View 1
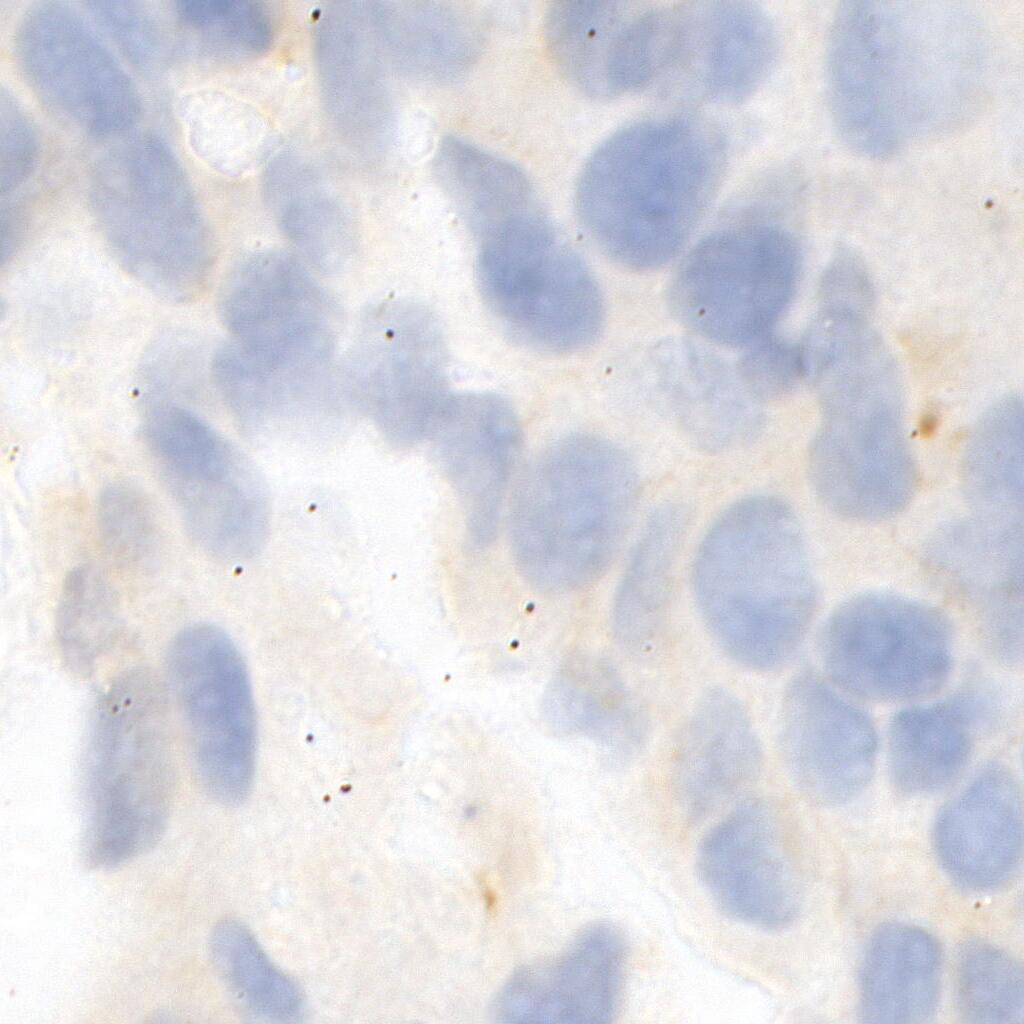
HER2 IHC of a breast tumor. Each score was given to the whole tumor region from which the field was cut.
The region is negative for HER2 by immunohistochemistry (score 0).
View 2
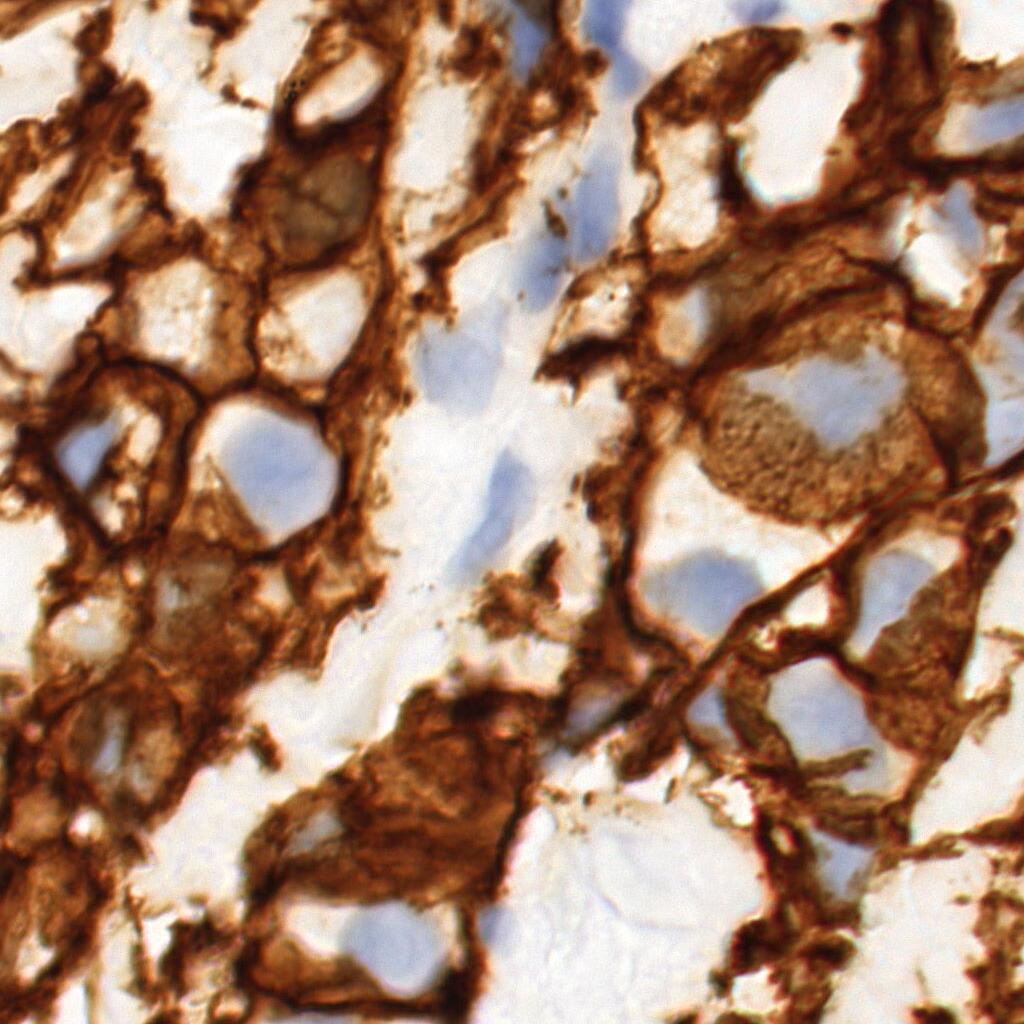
The region scores 3+, a score defined as intense, complete circumferential membrane staining in over 10% of tumor cells. The result is positive.
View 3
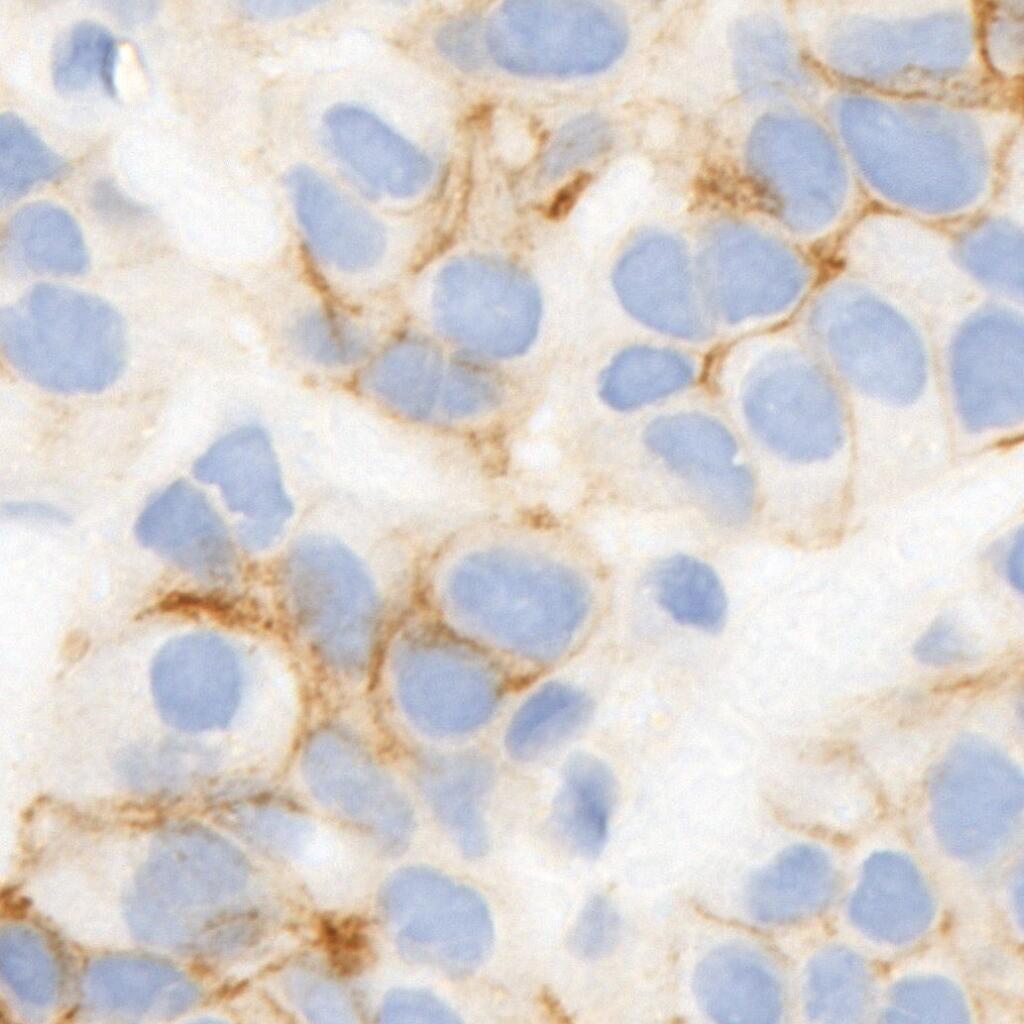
IHC score of the tumor region: 1+, negative.
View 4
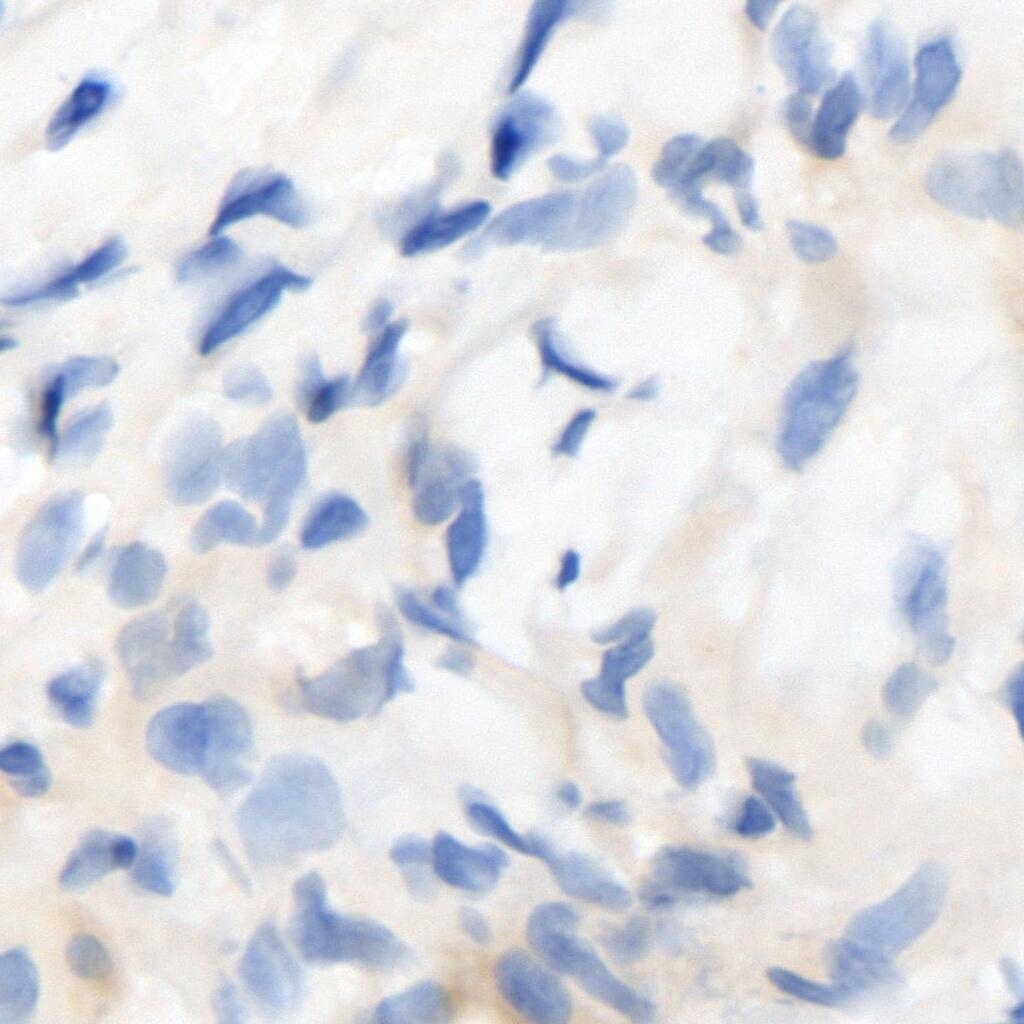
The region scores 0, which is negative.